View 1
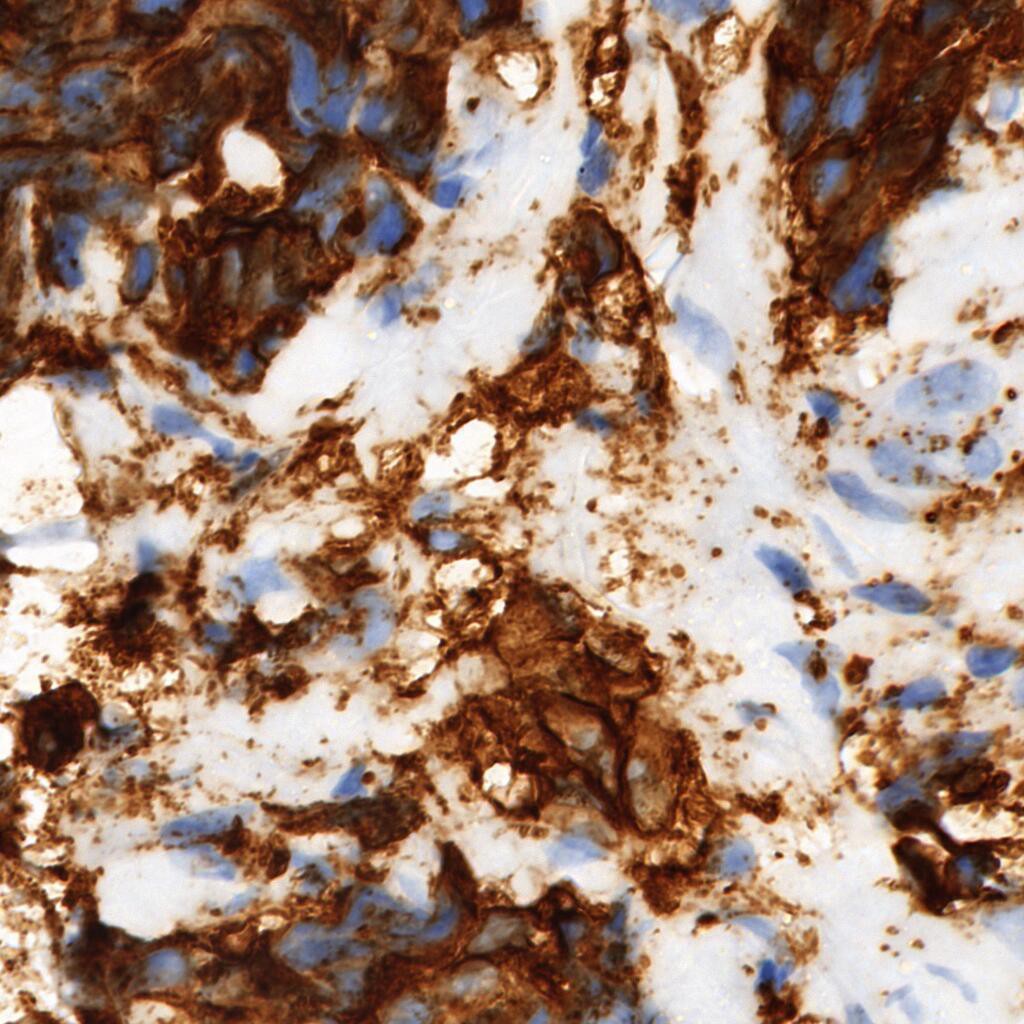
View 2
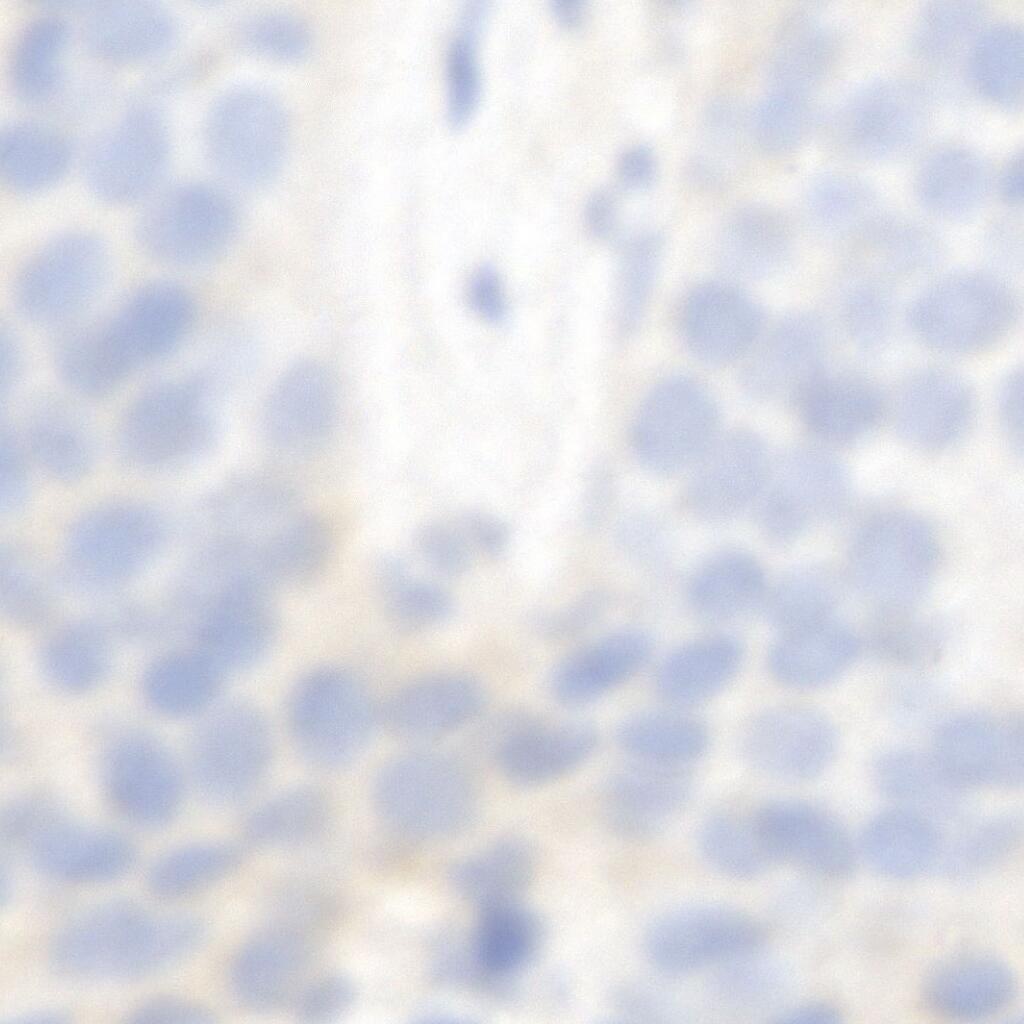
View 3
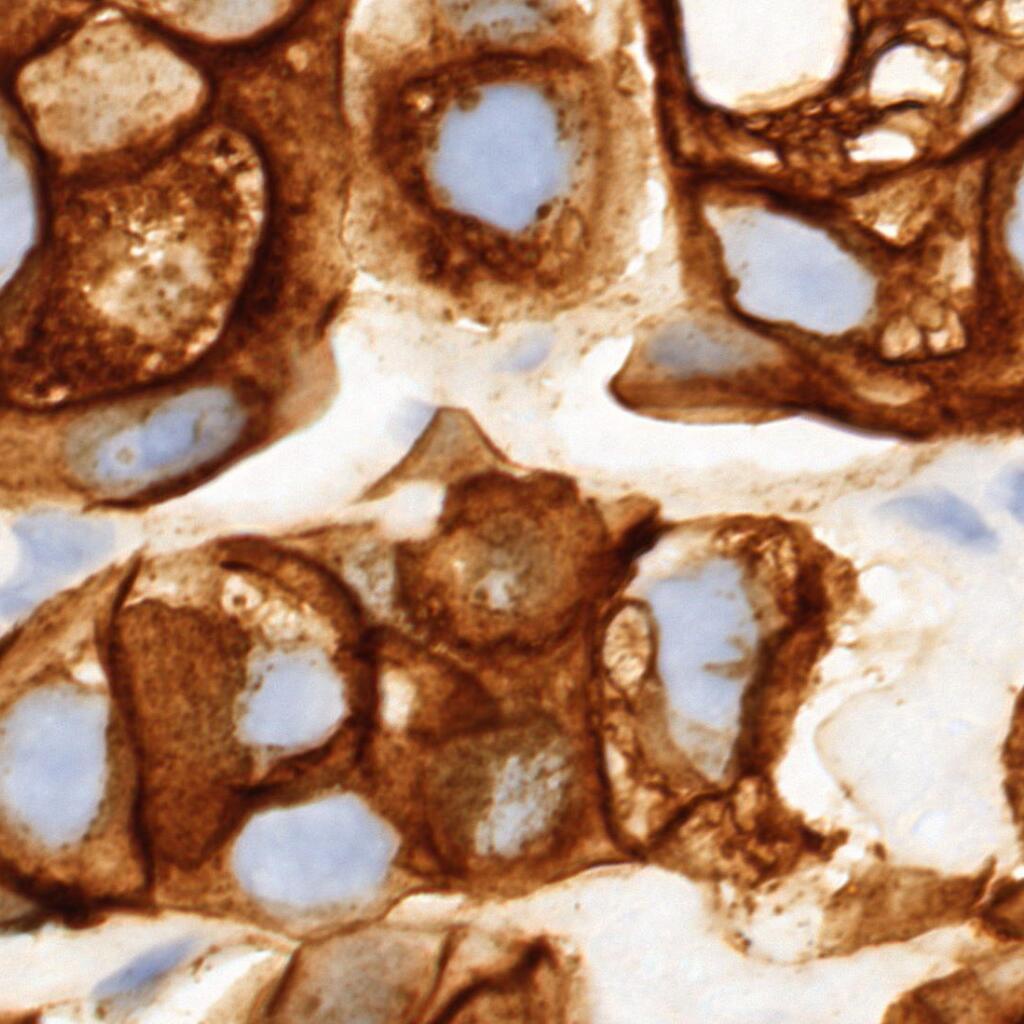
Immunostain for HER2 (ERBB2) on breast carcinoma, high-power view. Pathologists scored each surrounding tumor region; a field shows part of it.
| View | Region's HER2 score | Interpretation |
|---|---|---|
| 1 | 3+ | positive |
| 2 | 0 | negative |
| 3 | 3+ | positive |